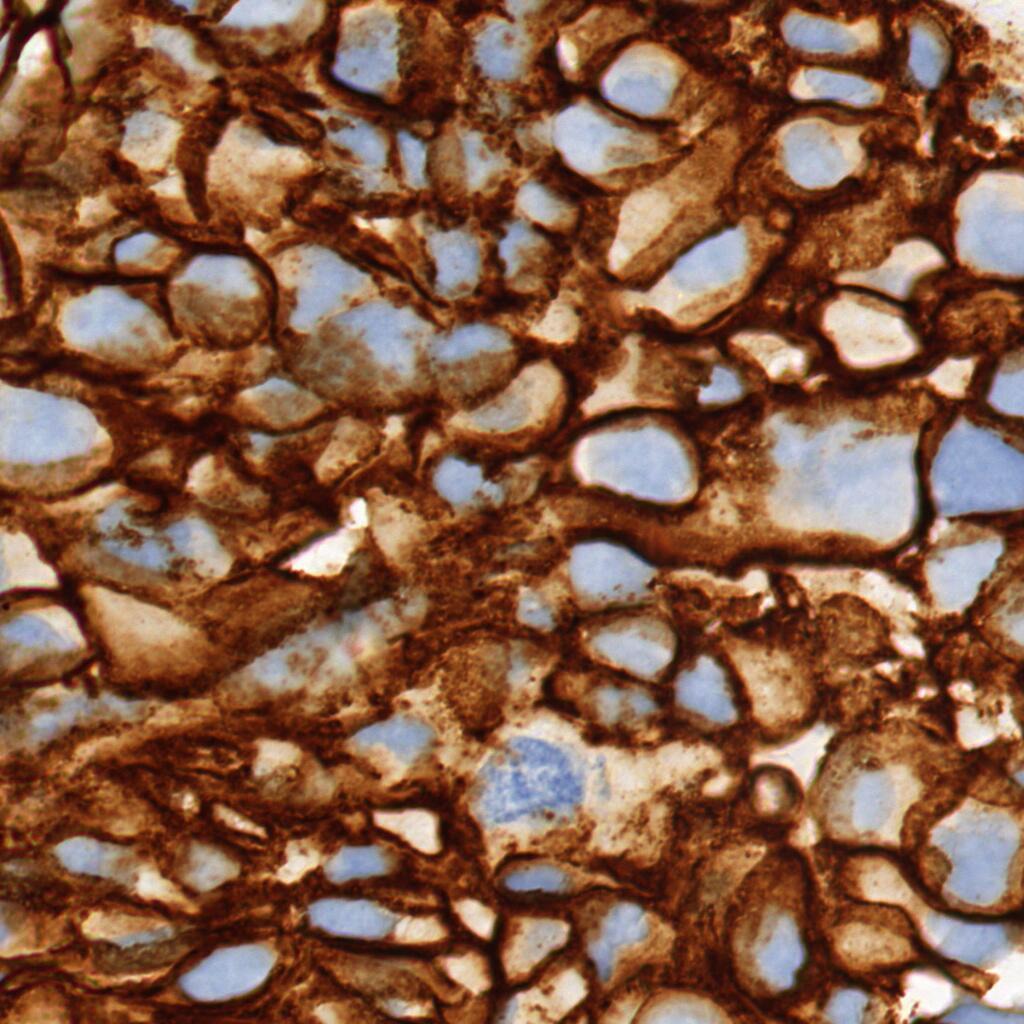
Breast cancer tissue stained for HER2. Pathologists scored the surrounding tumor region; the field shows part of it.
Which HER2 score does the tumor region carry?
HER2 score of the region: 3+, positive. This score means intense, complete circumferential membrane staining in over 10% of tumor cells. One field does not decide a patient's score, which is read over all tumor cells in the specimen.